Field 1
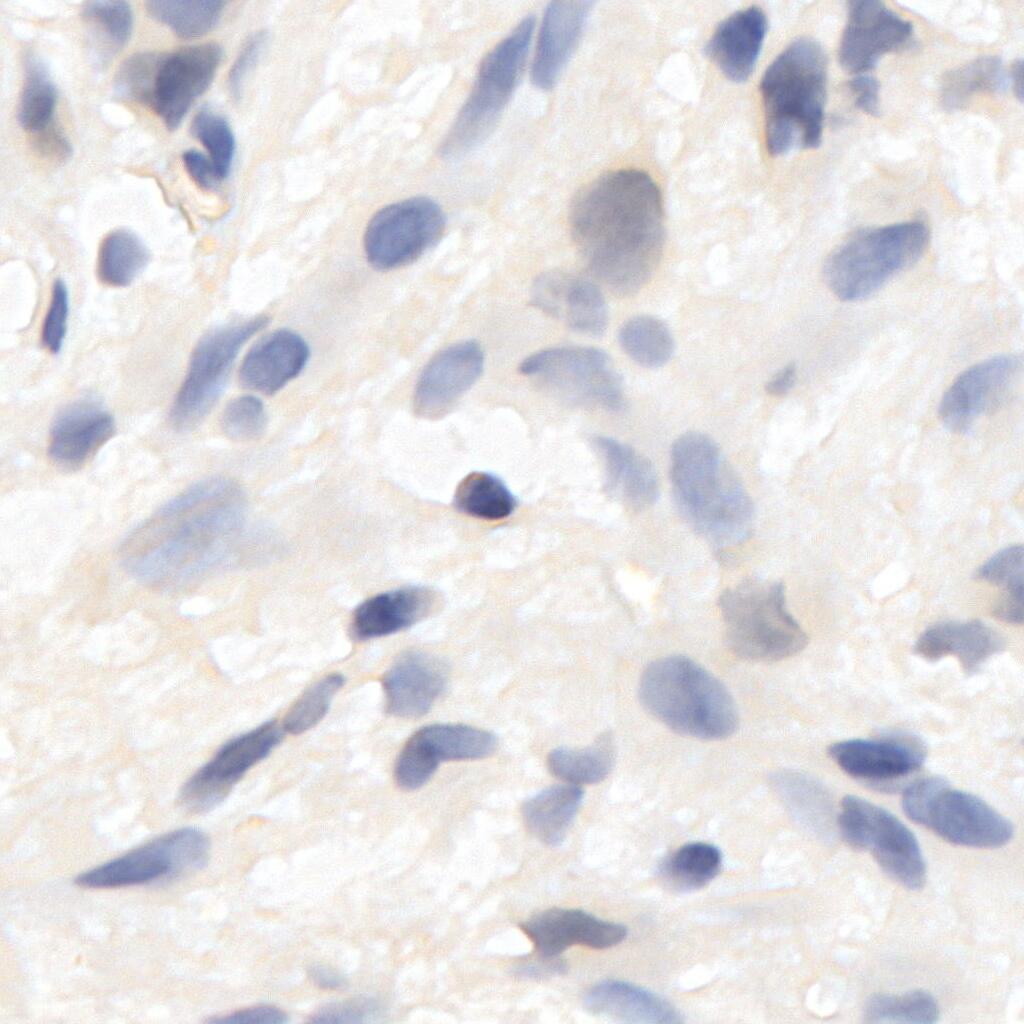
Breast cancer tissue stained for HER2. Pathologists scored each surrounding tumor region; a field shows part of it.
Region's HER2 IHC score: 0 (negative).
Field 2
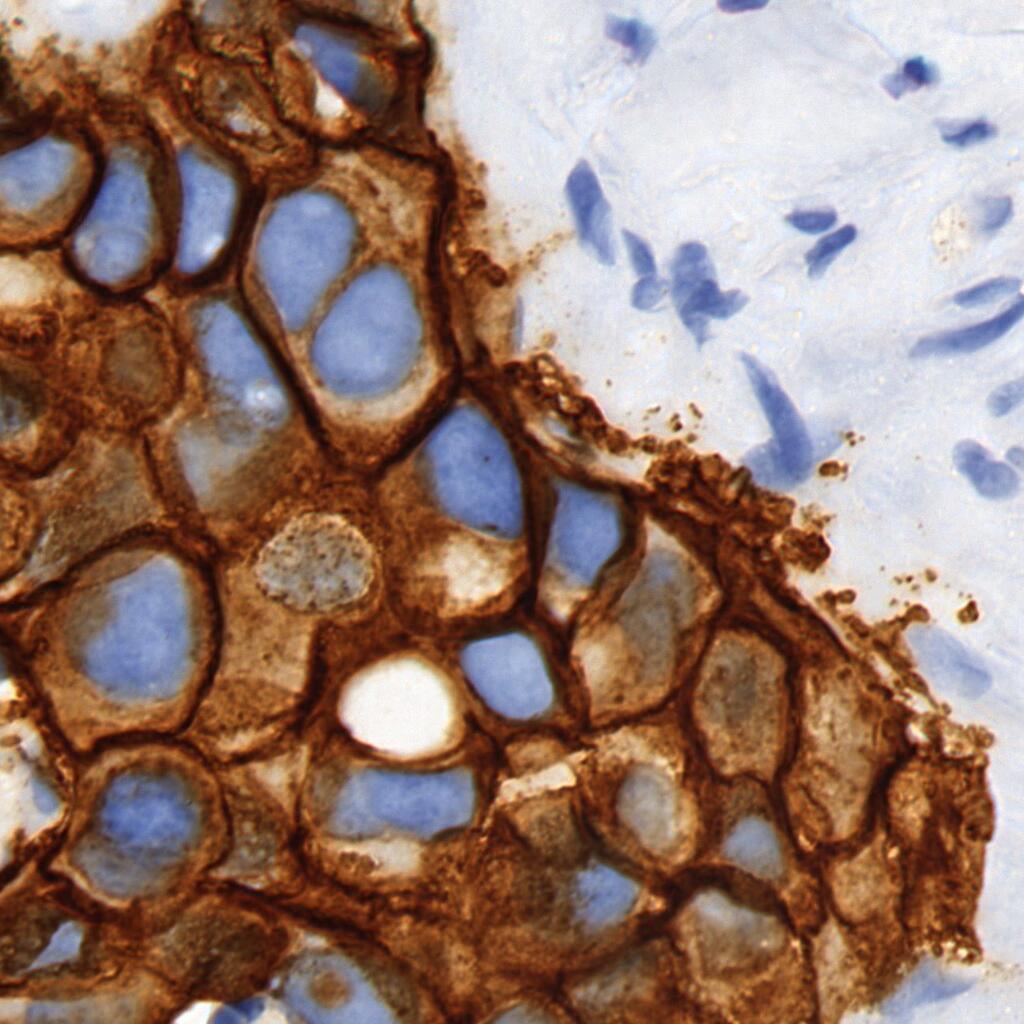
IHC score of the tumor region: 3+, positive.
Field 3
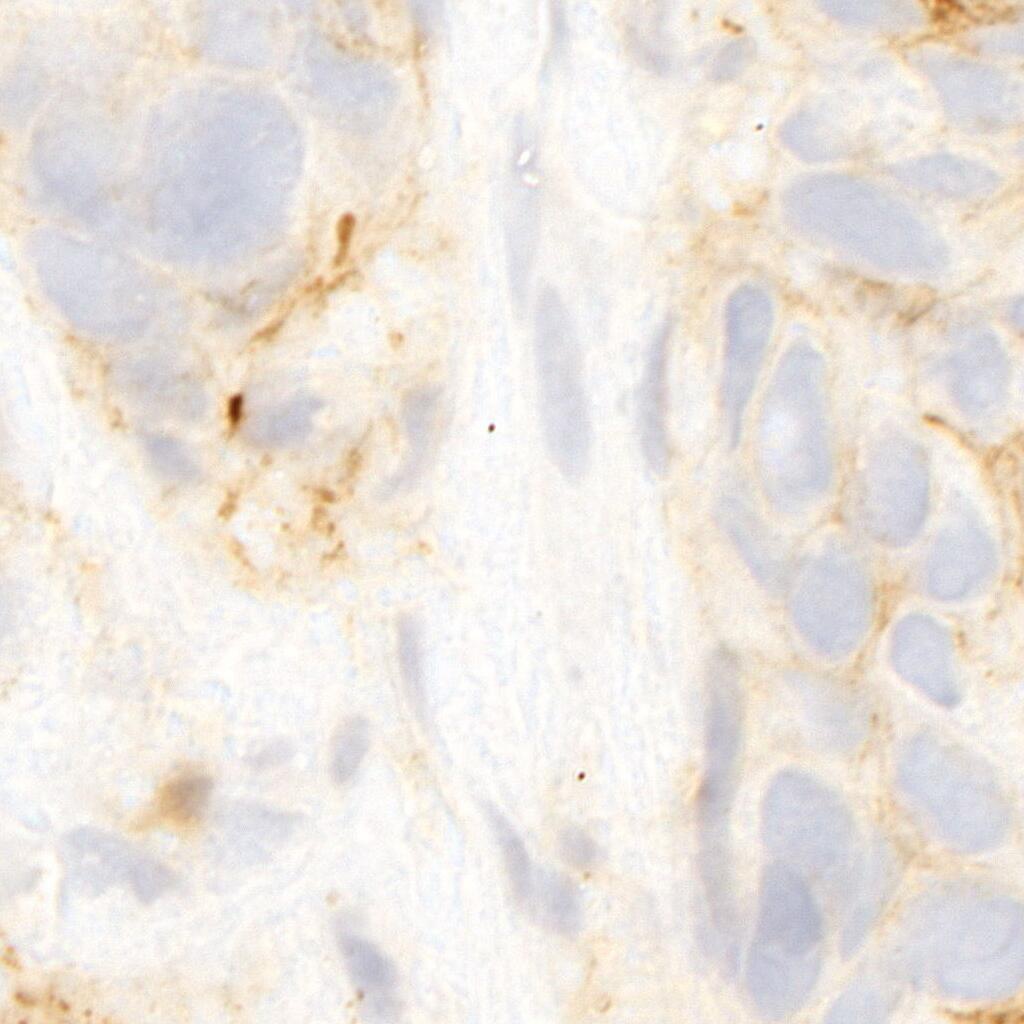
The region scores 1+, a score defined as faint or weak, incomplete membrane staining. The result is negative.